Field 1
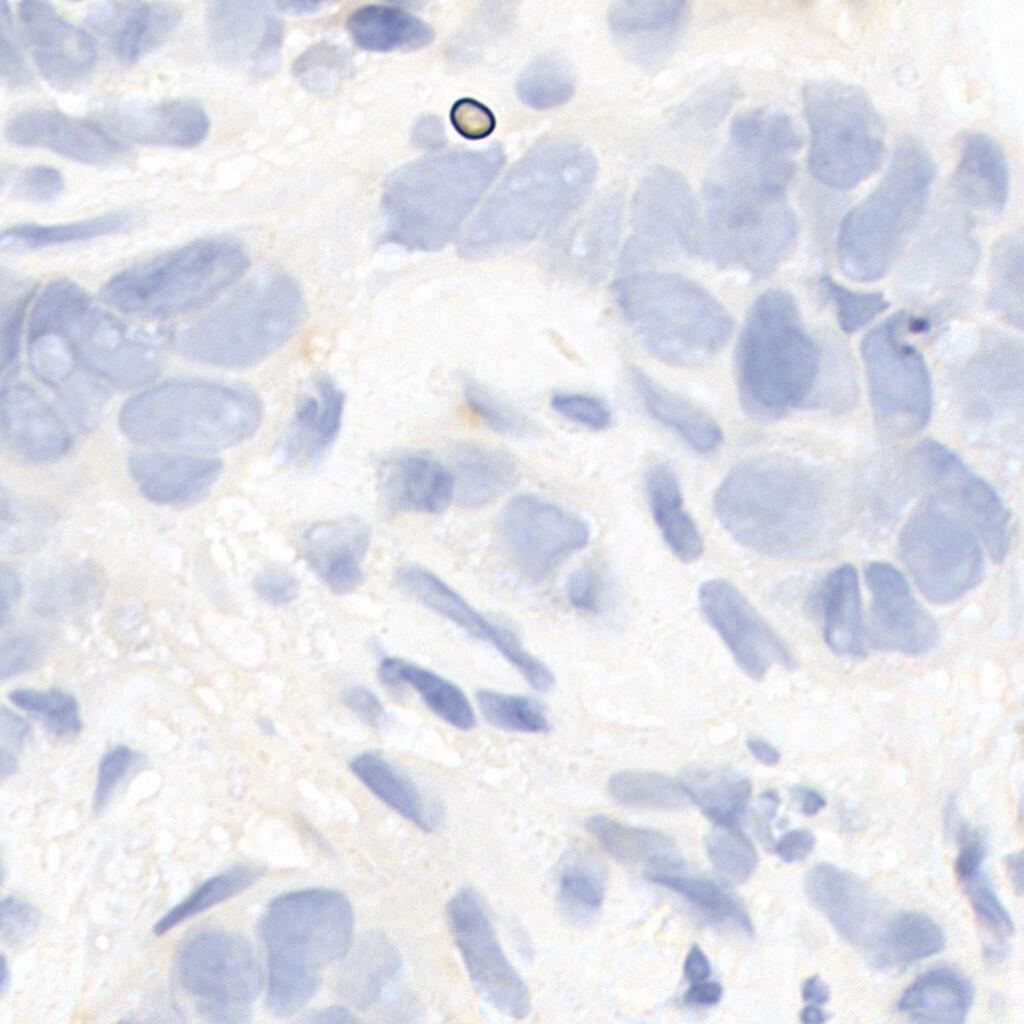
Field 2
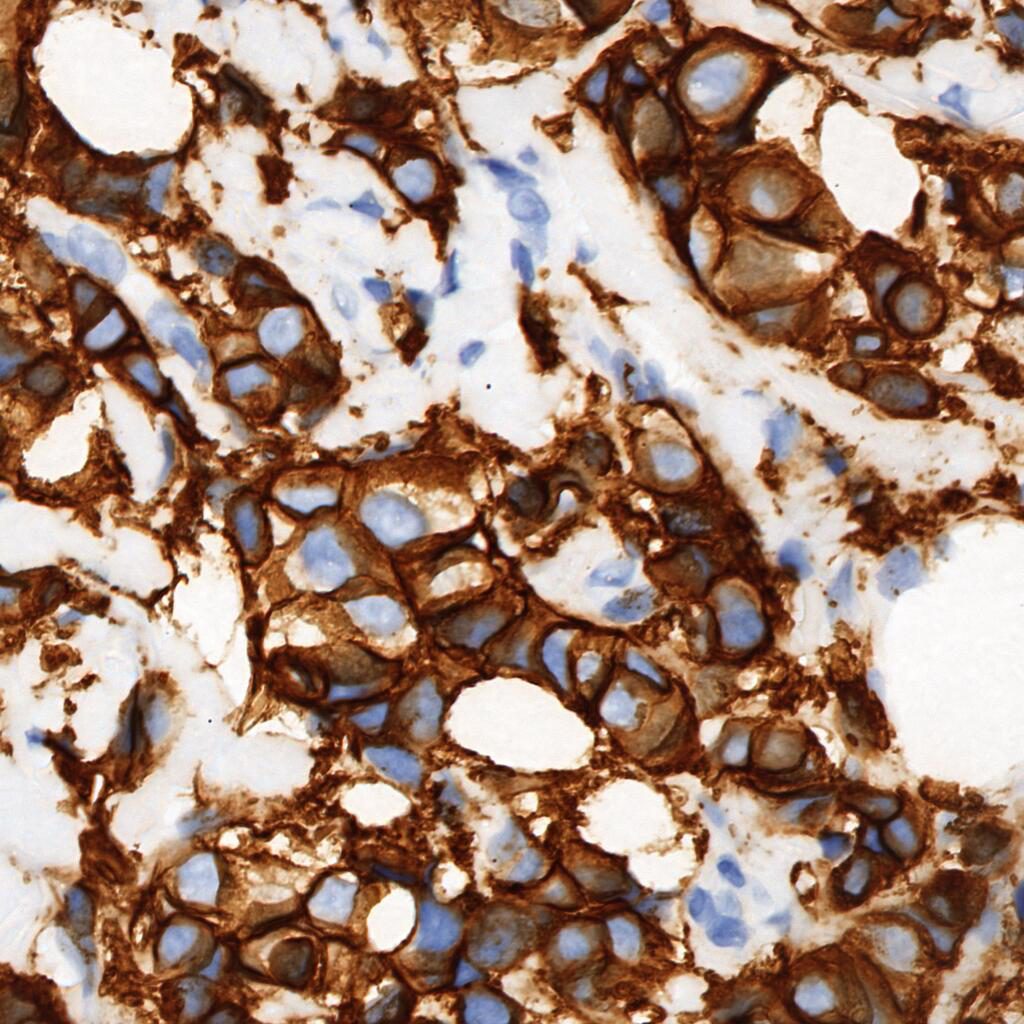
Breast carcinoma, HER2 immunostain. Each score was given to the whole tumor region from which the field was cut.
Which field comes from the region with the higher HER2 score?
The region of Field 2 (3+) scores higher than the region of Field 1 (0).
Field 1: negative.
Field 2: positive.